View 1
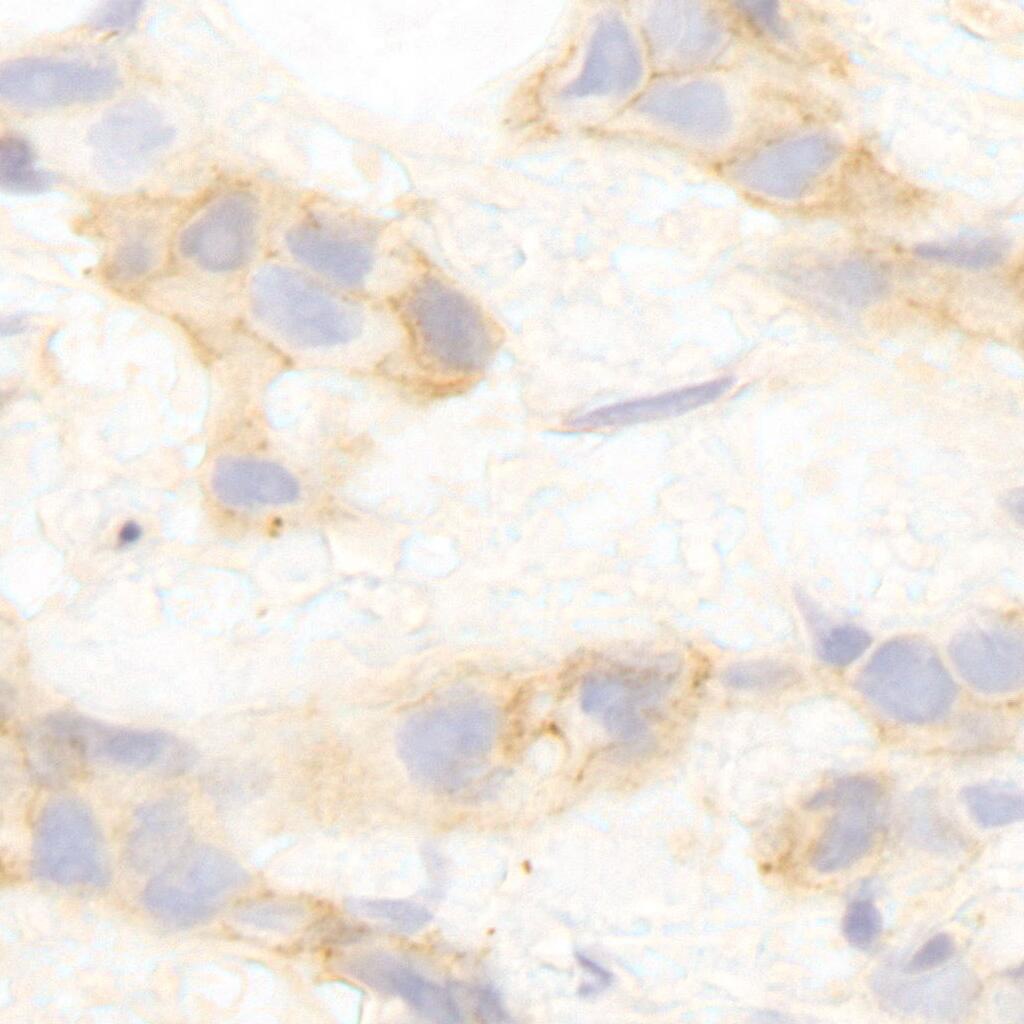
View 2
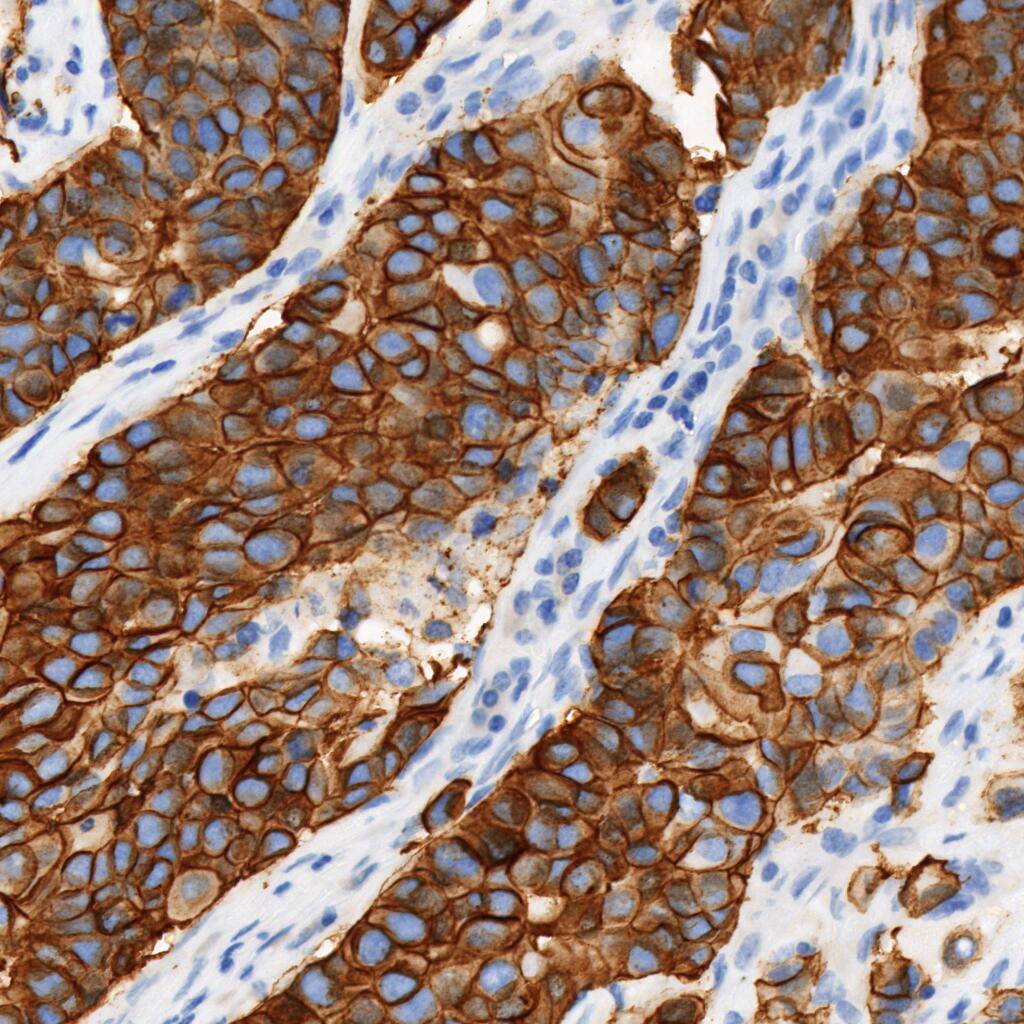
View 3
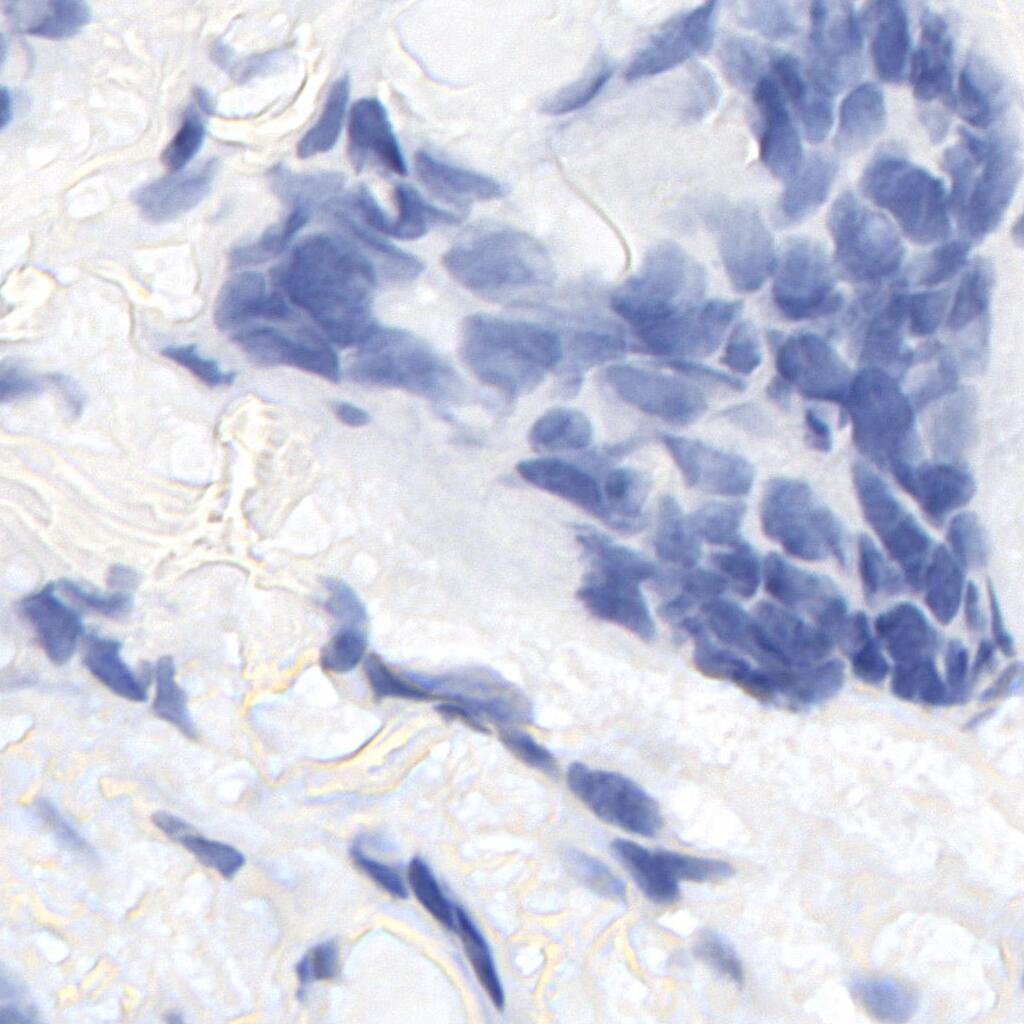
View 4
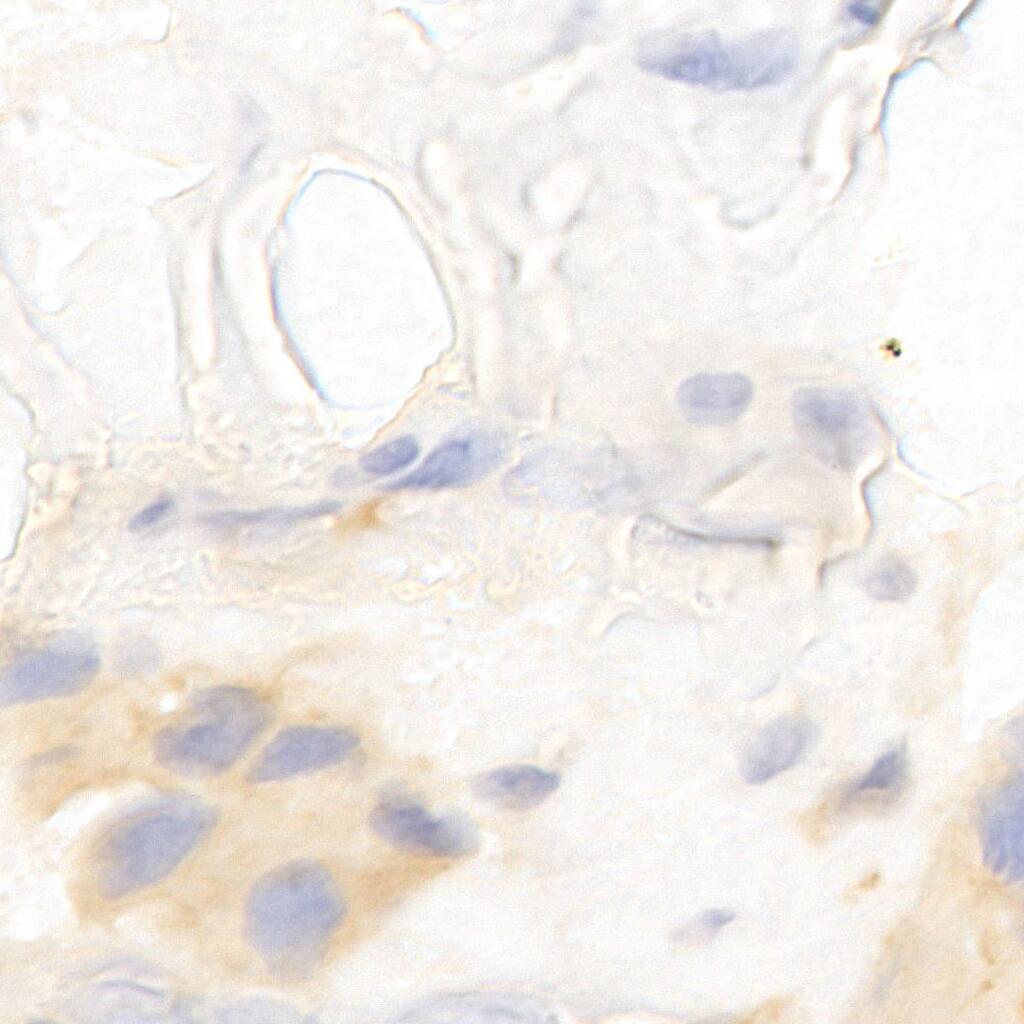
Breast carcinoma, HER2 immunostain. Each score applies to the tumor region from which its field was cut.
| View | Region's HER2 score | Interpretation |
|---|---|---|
| 1 | 1+ | negative |
| 2 | 3+ | positive |
| 3 | 0 | negative |
| 4 | 1+ | negative |